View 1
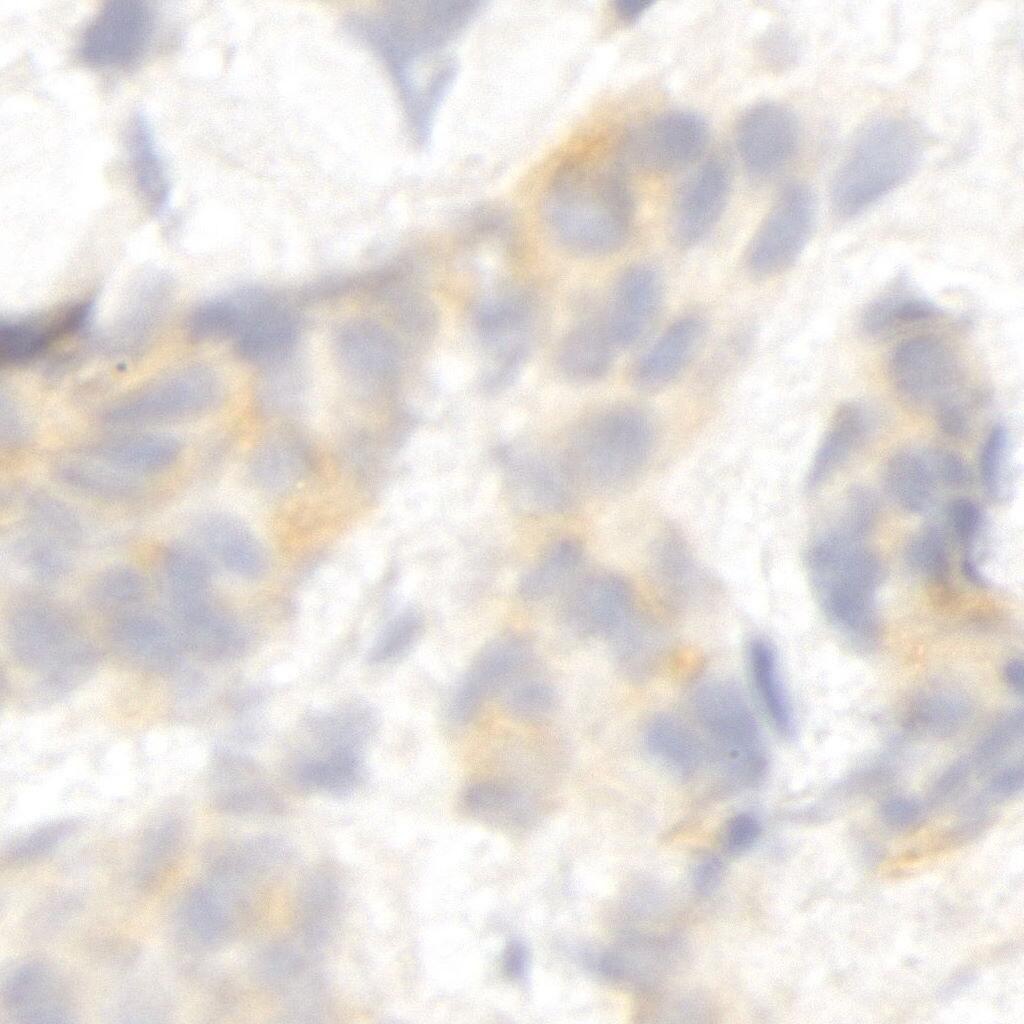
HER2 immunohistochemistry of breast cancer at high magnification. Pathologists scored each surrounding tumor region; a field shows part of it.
{"region_her2_ihc_score": "0", "interpretation": "negative"}
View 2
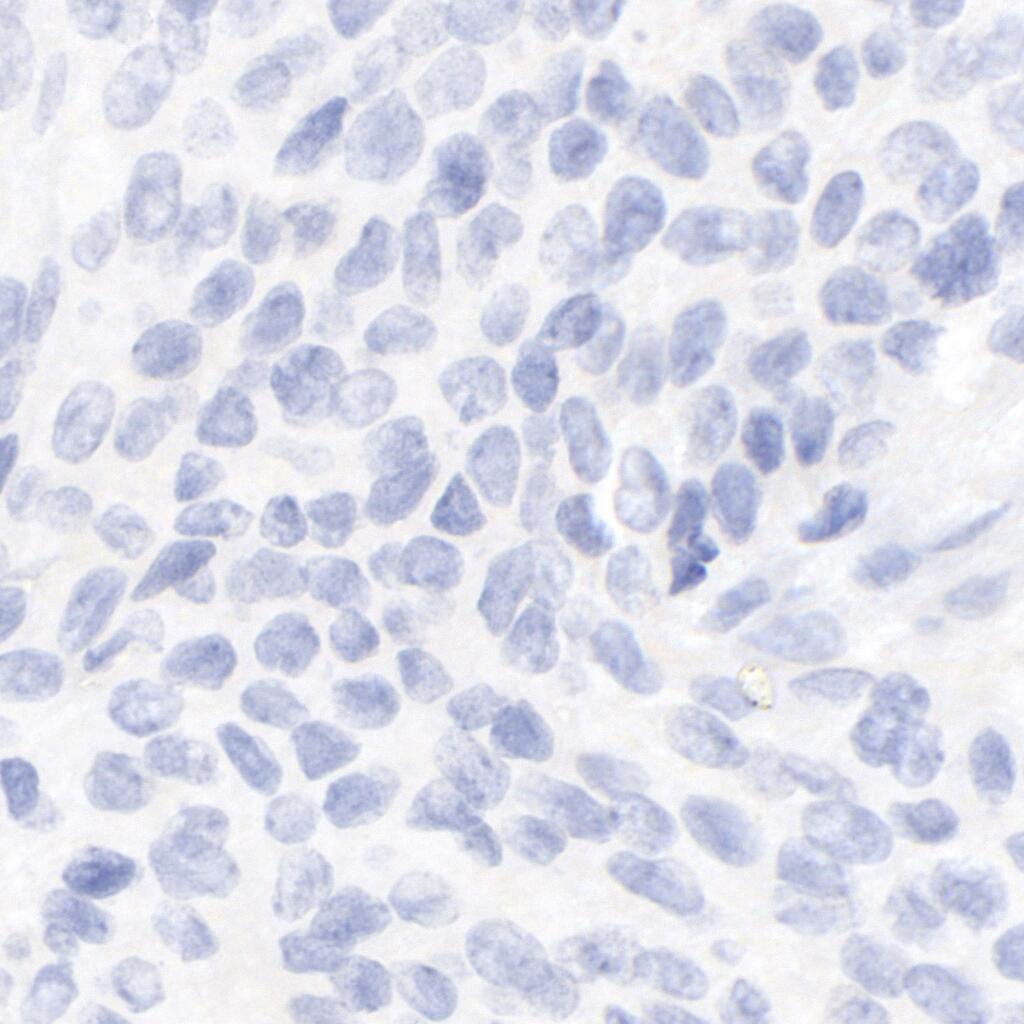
{"region_her2_ihc_score": "0", "interpretation": "negative"}